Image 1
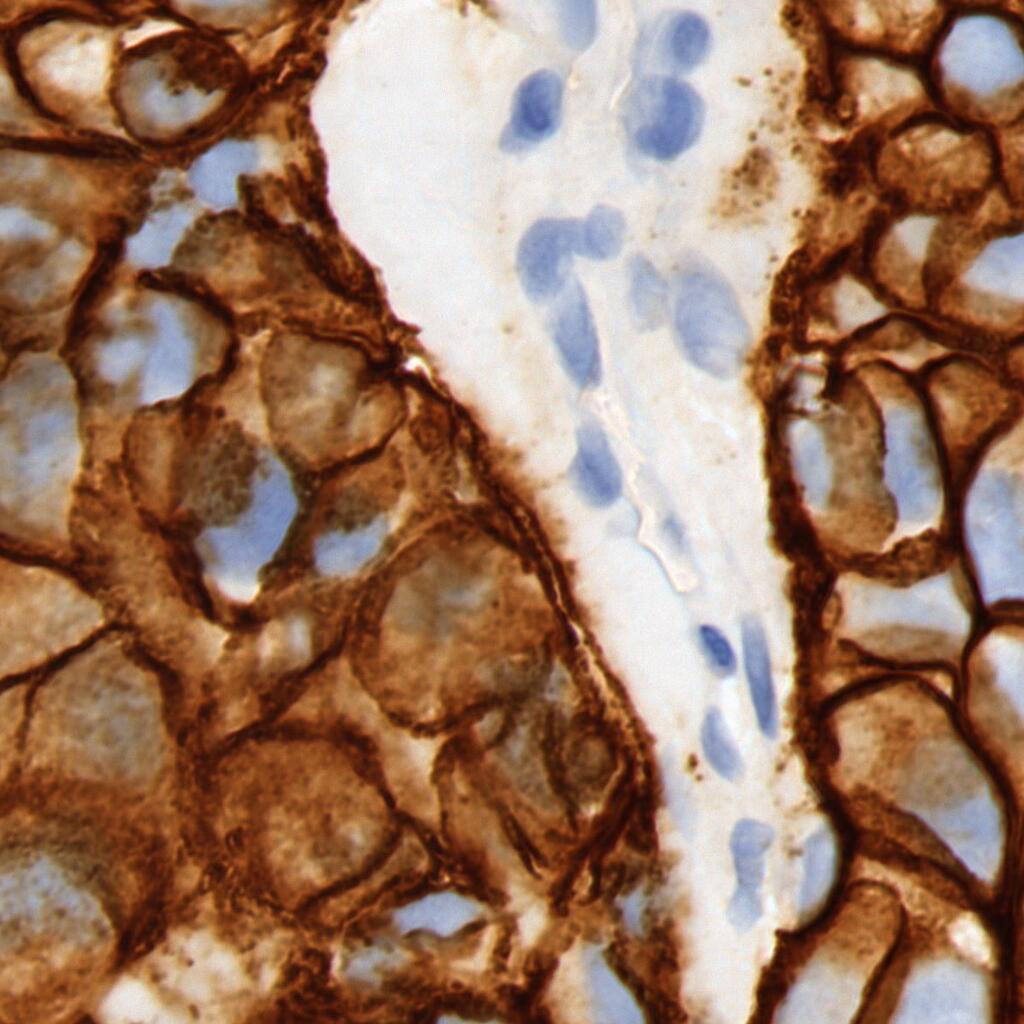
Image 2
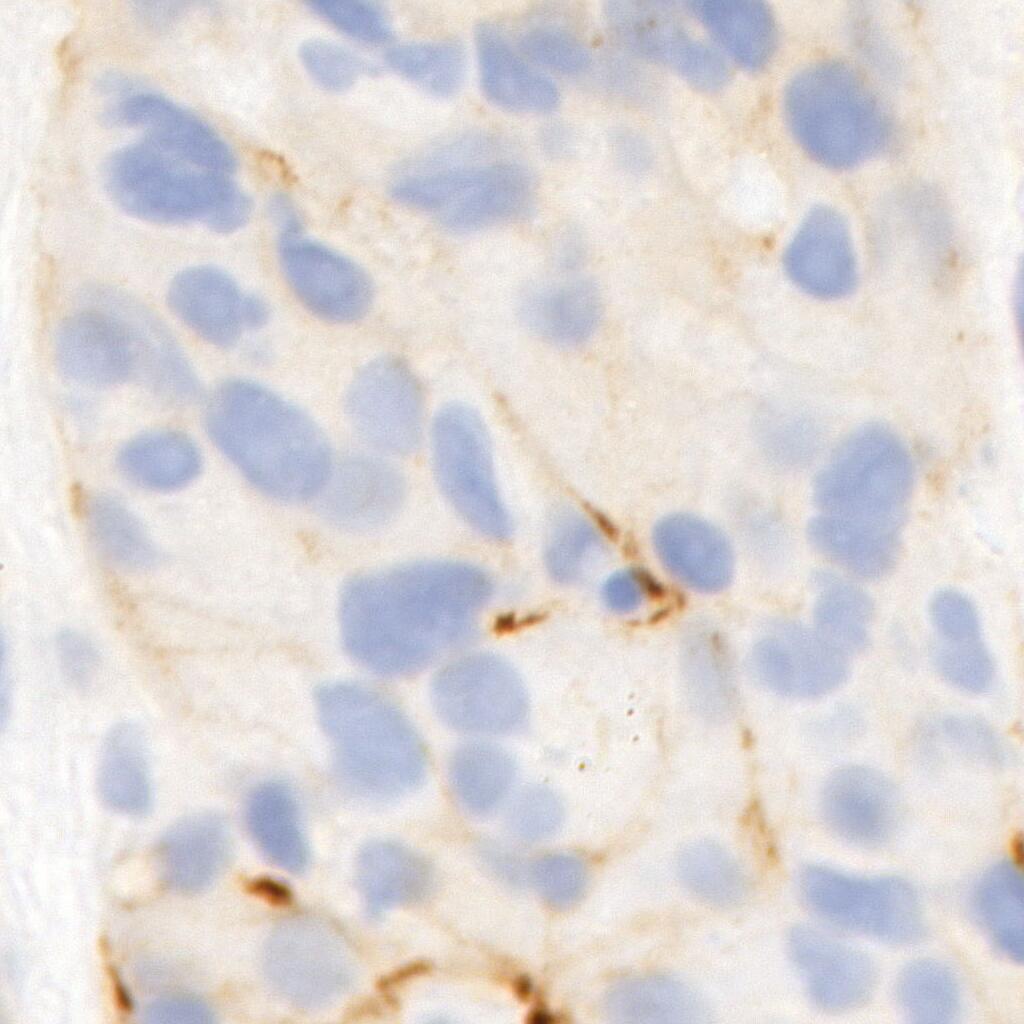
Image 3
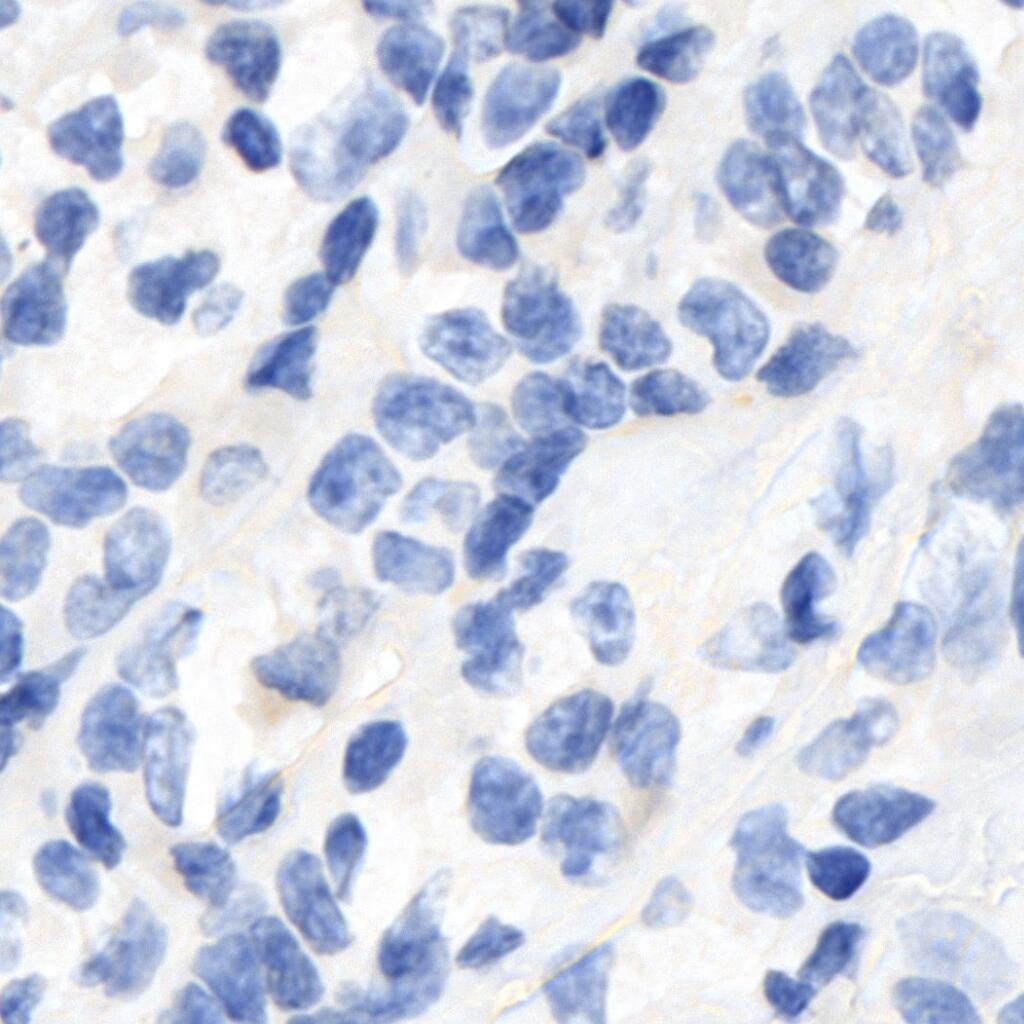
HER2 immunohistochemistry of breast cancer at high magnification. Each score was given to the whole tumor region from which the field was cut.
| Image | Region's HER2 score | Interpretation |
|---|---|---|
| 1 | 3+ | positive |
| 2 | 1+ | negative |
| 3 | 0 | negative |